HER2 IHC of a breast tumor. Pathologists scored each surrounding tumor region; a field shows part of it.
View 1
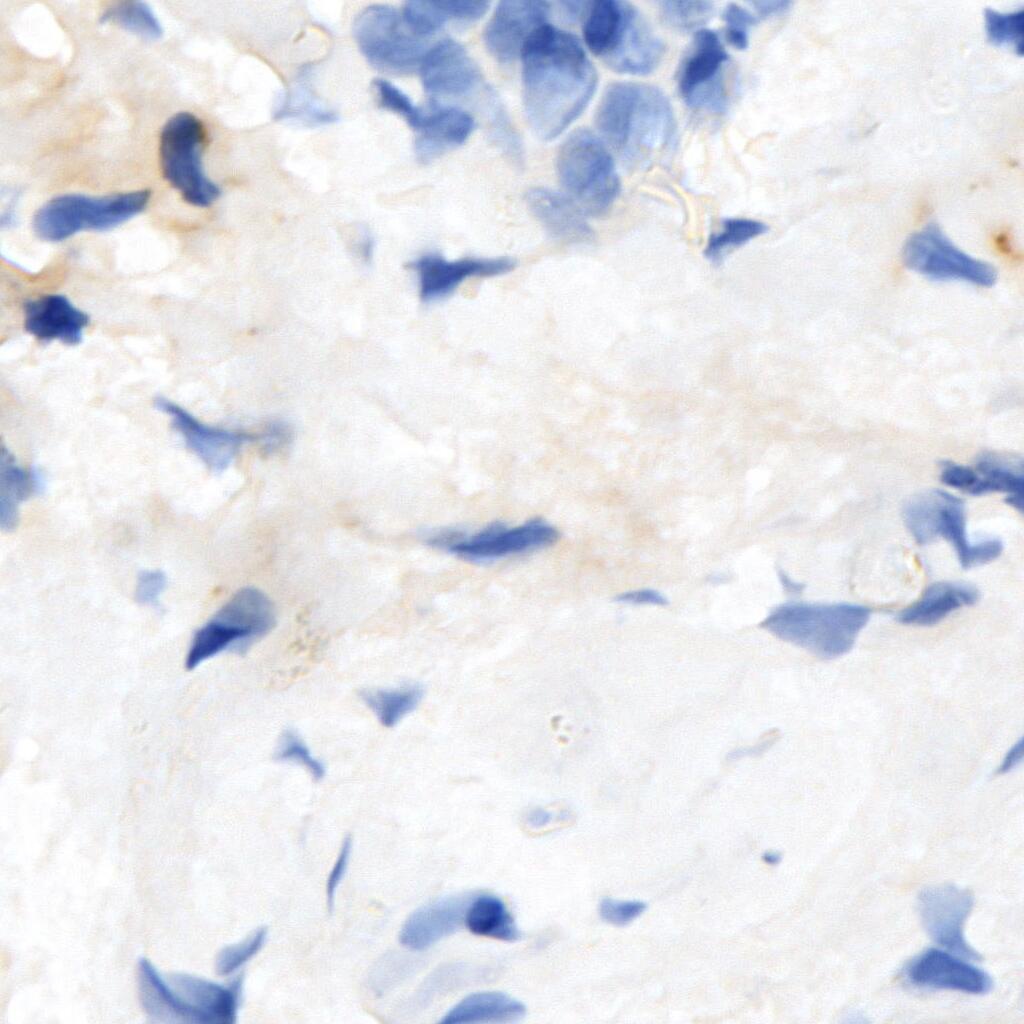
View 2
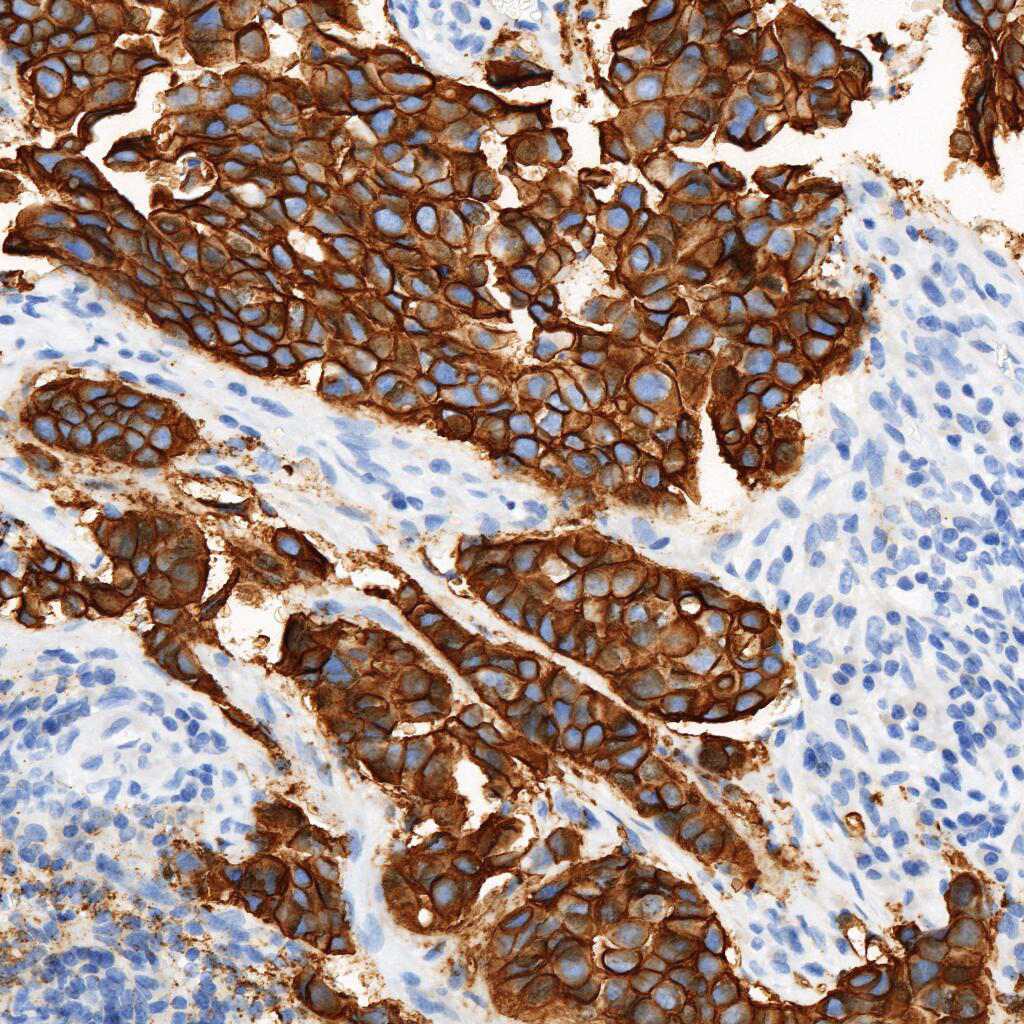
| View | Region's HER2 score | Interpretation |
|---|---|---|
| 1 | 0 | negative |
| 2 | 3+ | positive |